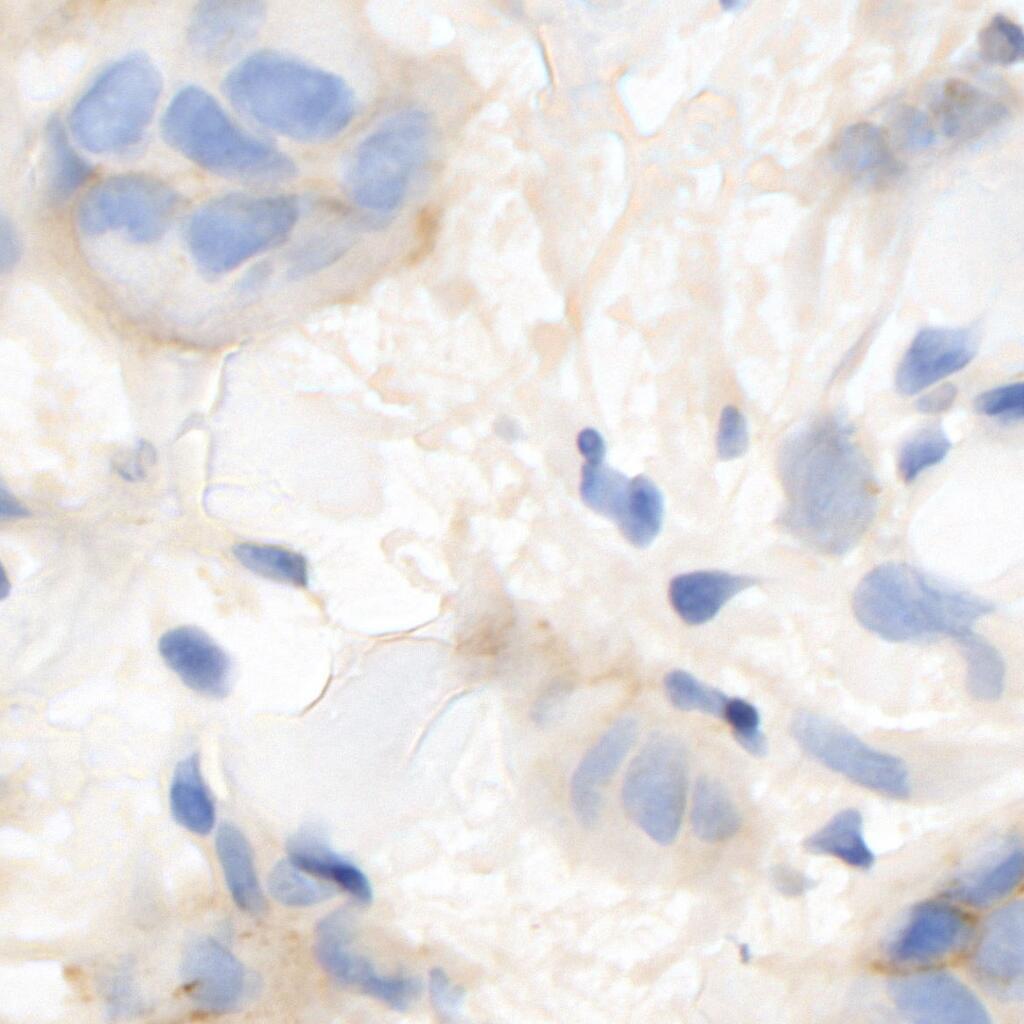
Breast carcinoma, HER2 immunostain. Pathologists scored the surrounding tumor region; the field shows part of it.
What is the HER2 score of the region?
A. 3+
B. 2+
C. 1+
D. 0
C. 1+